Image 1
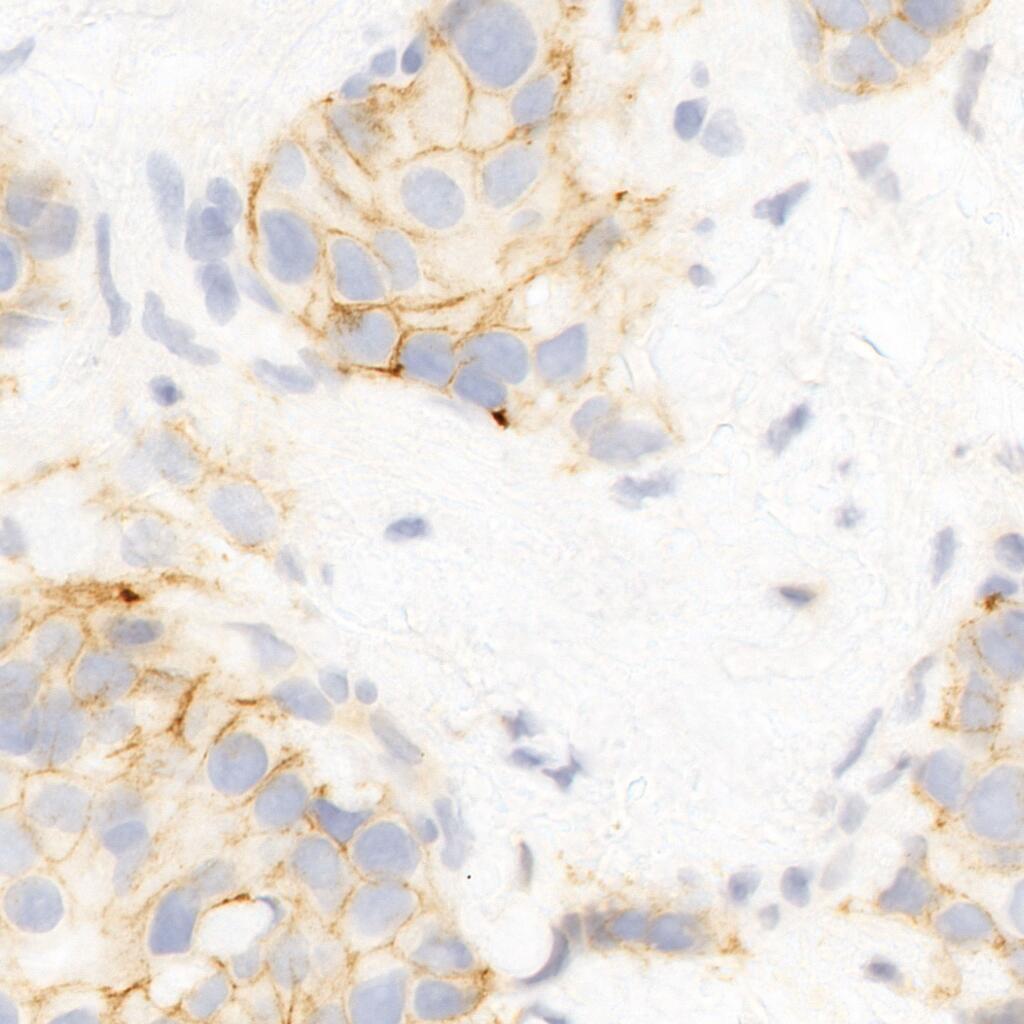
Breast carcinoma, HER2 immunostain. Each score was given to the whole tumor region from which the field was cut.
IHC score of the tumor region: 1+, negative.
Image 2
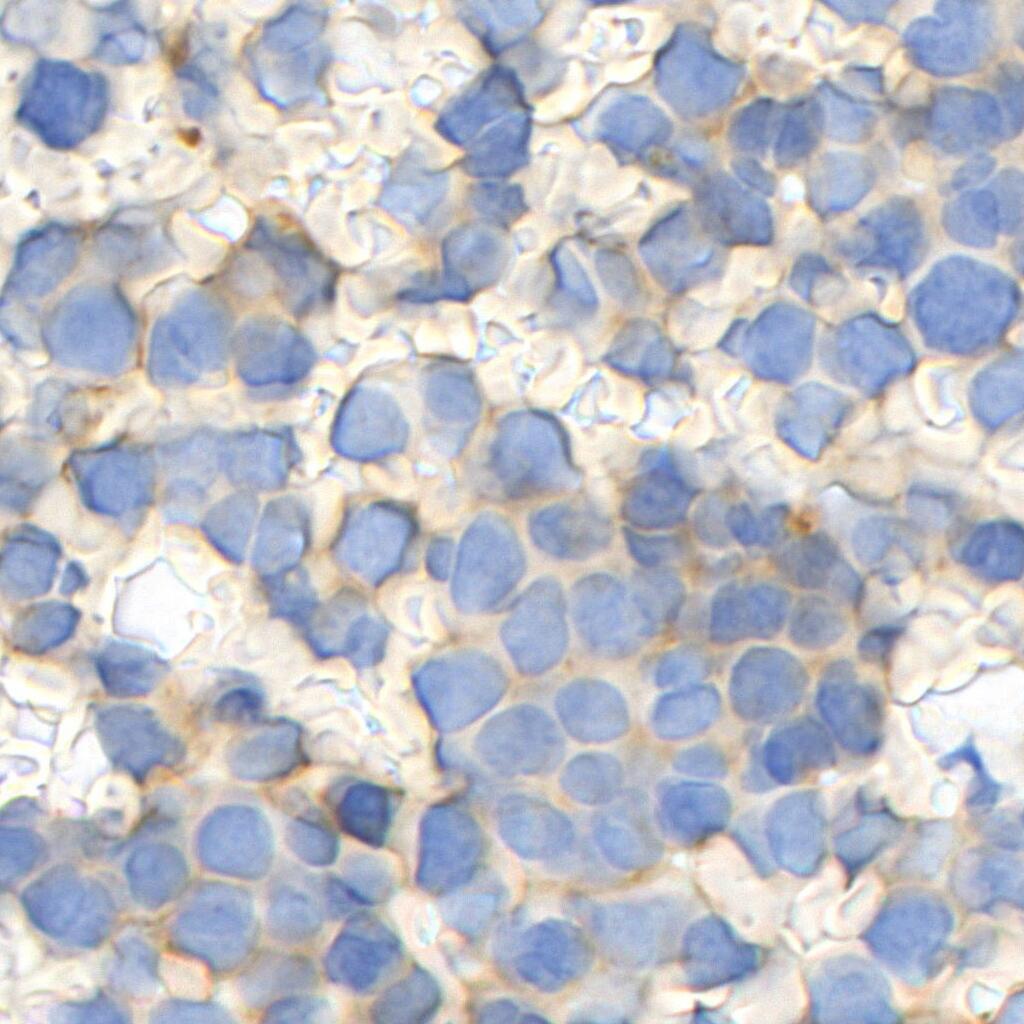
The region scores 1+, a score defined as faint or weak, incomplete membrane staining. The result is negative.